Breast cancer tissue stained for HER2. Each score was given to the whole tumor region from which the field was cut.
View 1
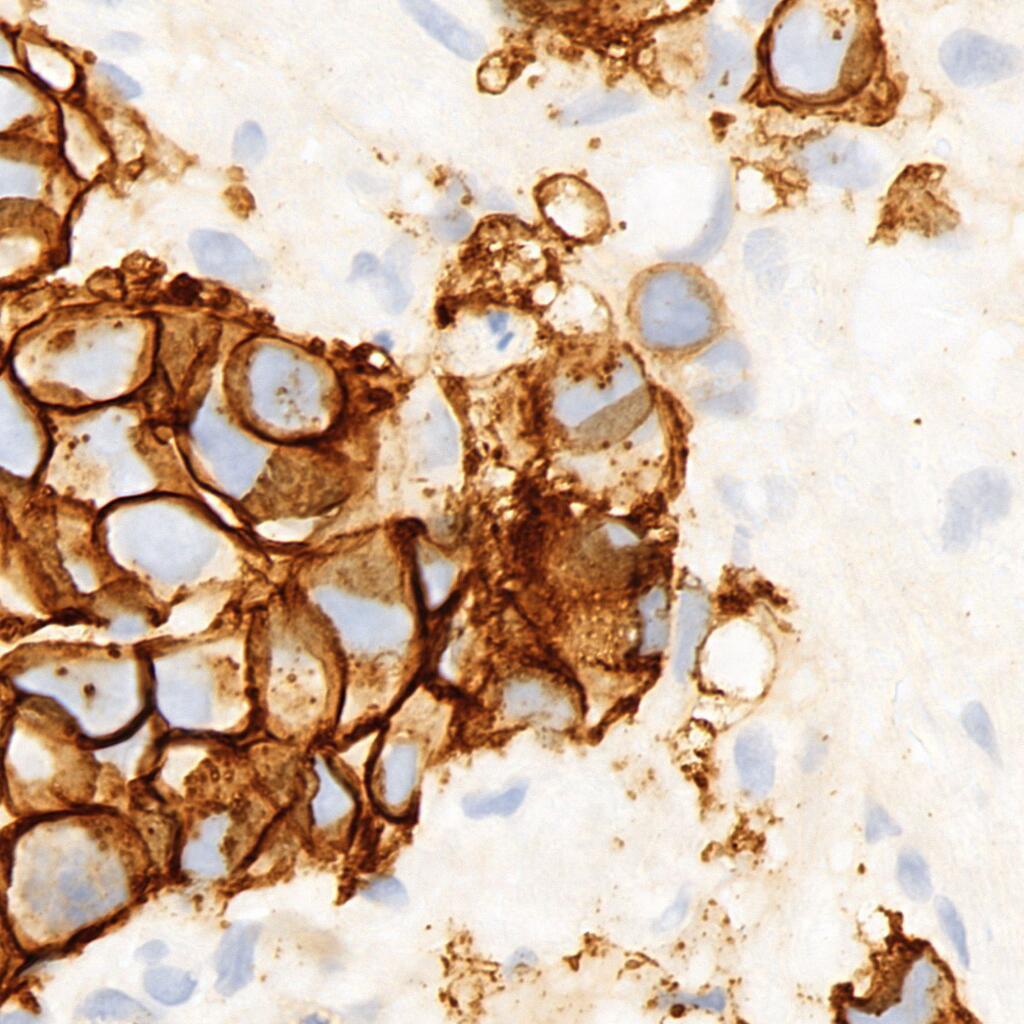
HER2 score of the region: 3+
Interpretation: positive
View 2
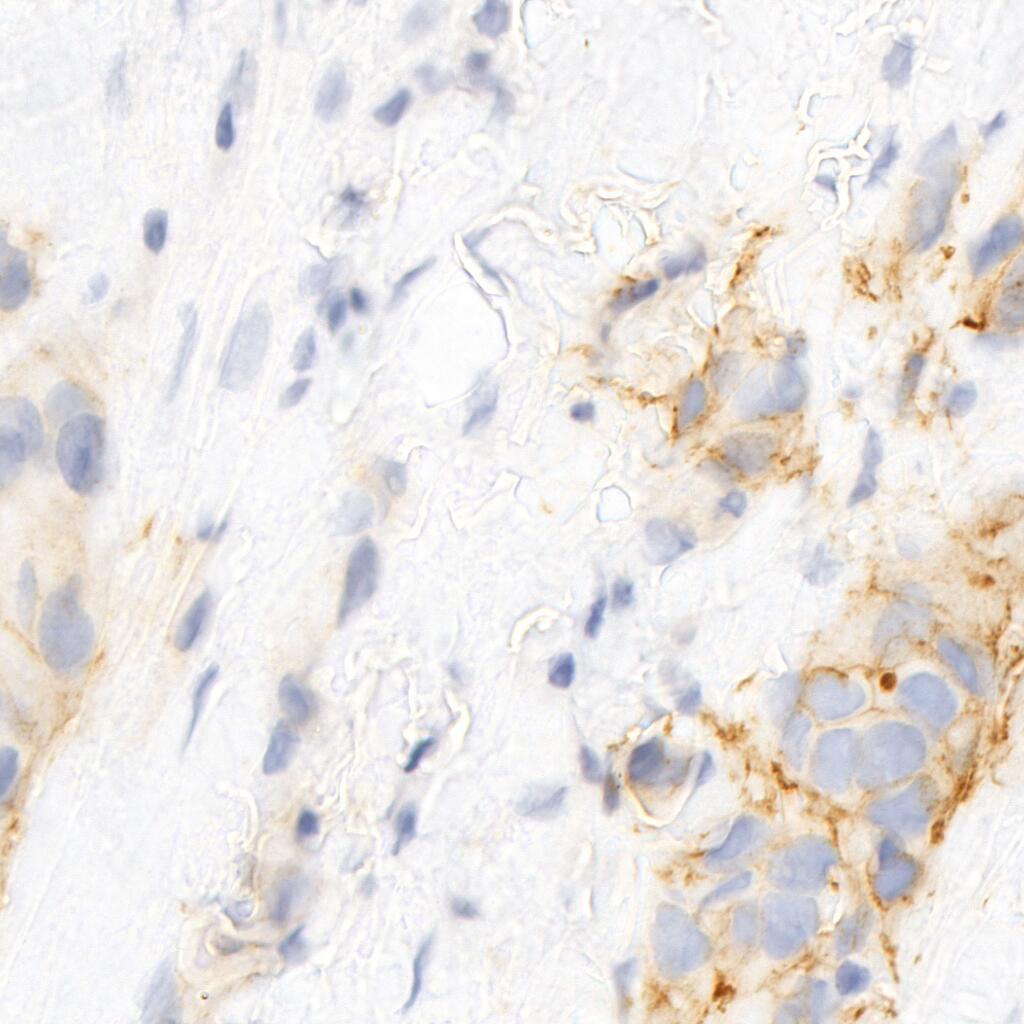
HER2 score of the region: 1+
Interpretation: negative